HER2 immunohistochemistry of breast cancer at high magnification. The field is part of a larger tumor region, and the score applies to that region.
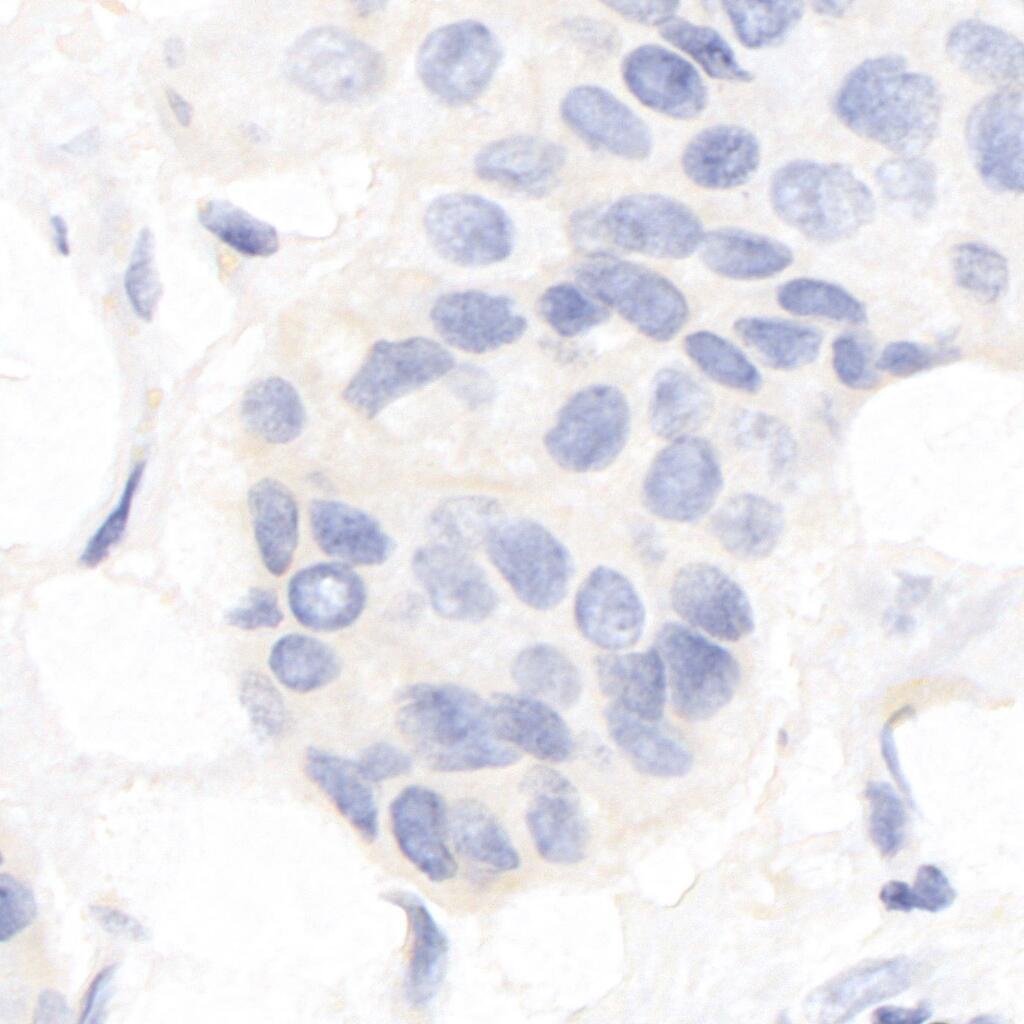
The region scores 0, which is negative.